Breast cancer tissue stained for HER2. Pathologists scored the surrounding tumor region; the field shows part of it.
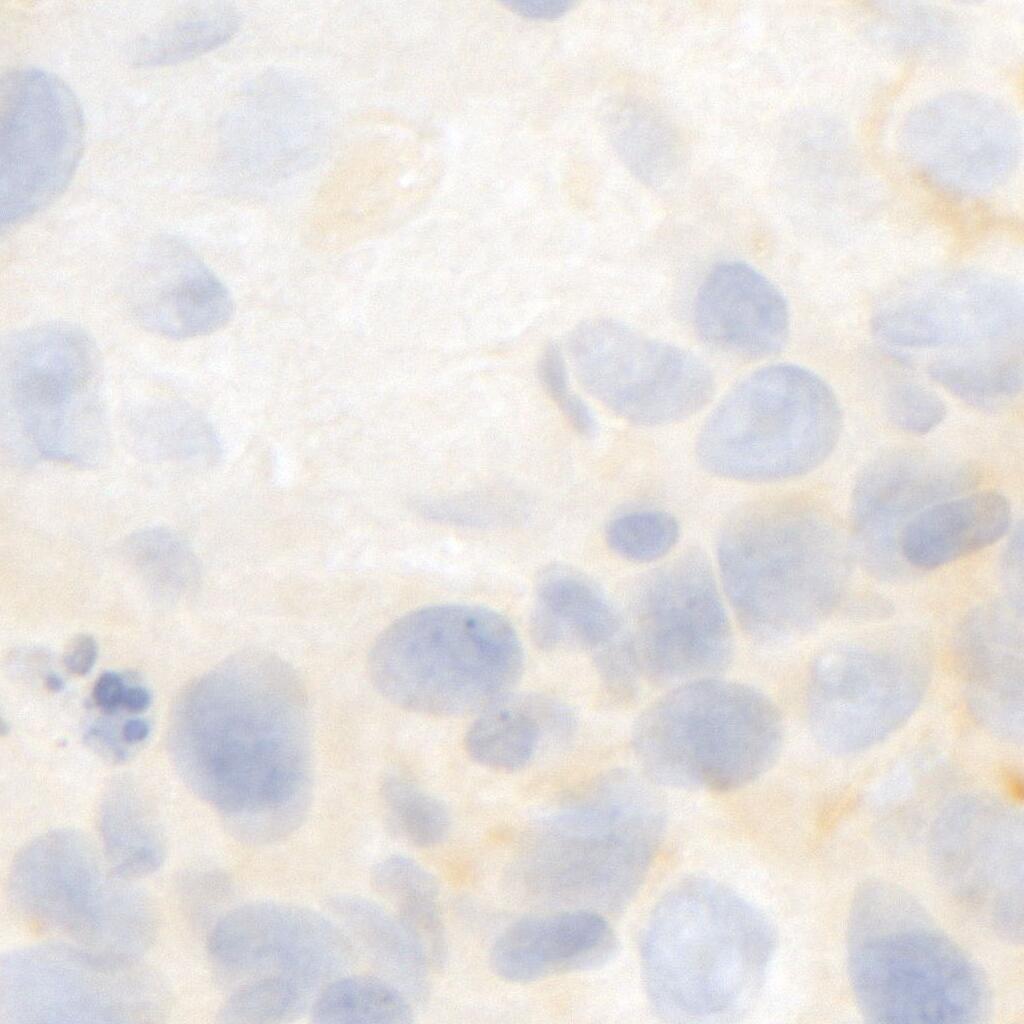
IHC score of the tumor region: 1+
Interpretation: negative